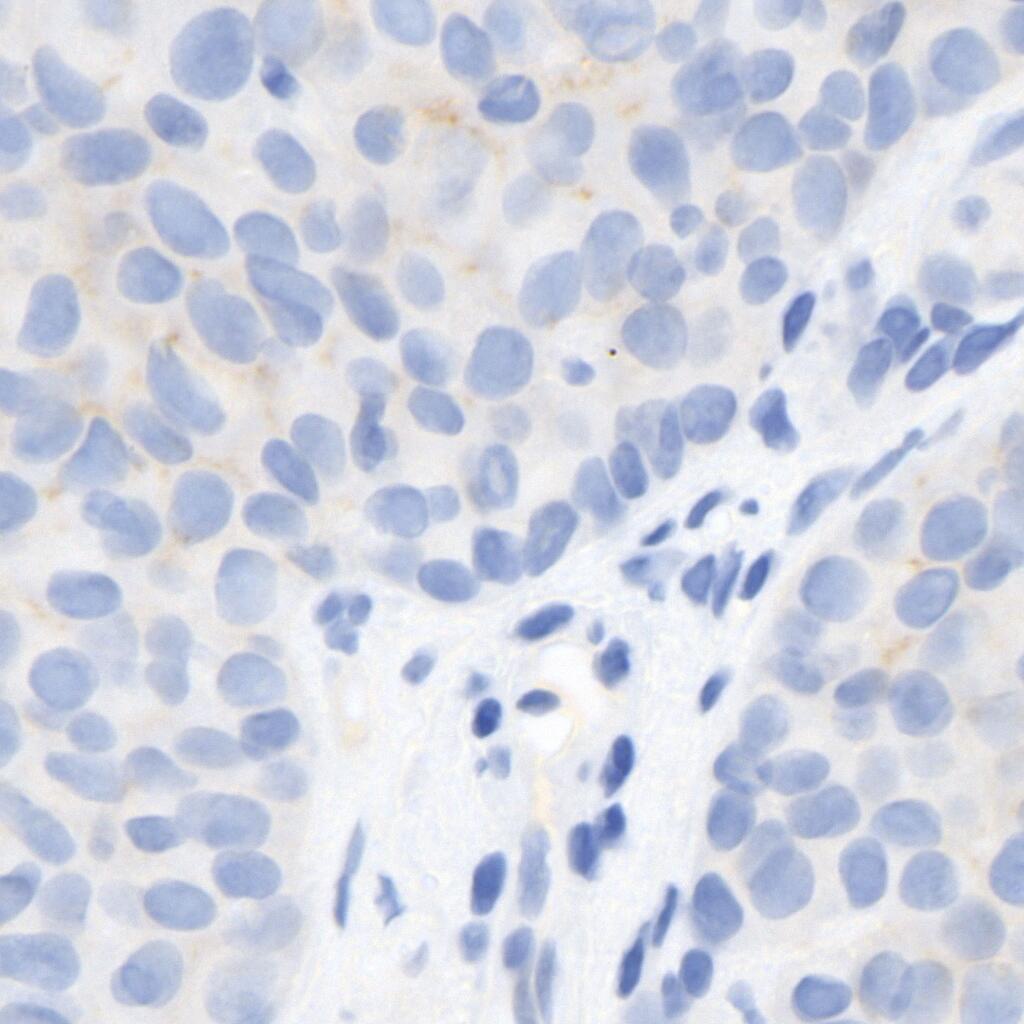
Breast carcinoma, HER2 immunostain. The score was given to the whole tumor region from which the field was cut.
The region scores 0, which is negative. One field does not decide a patient's score, which is read over all tumor cells in the specimen.